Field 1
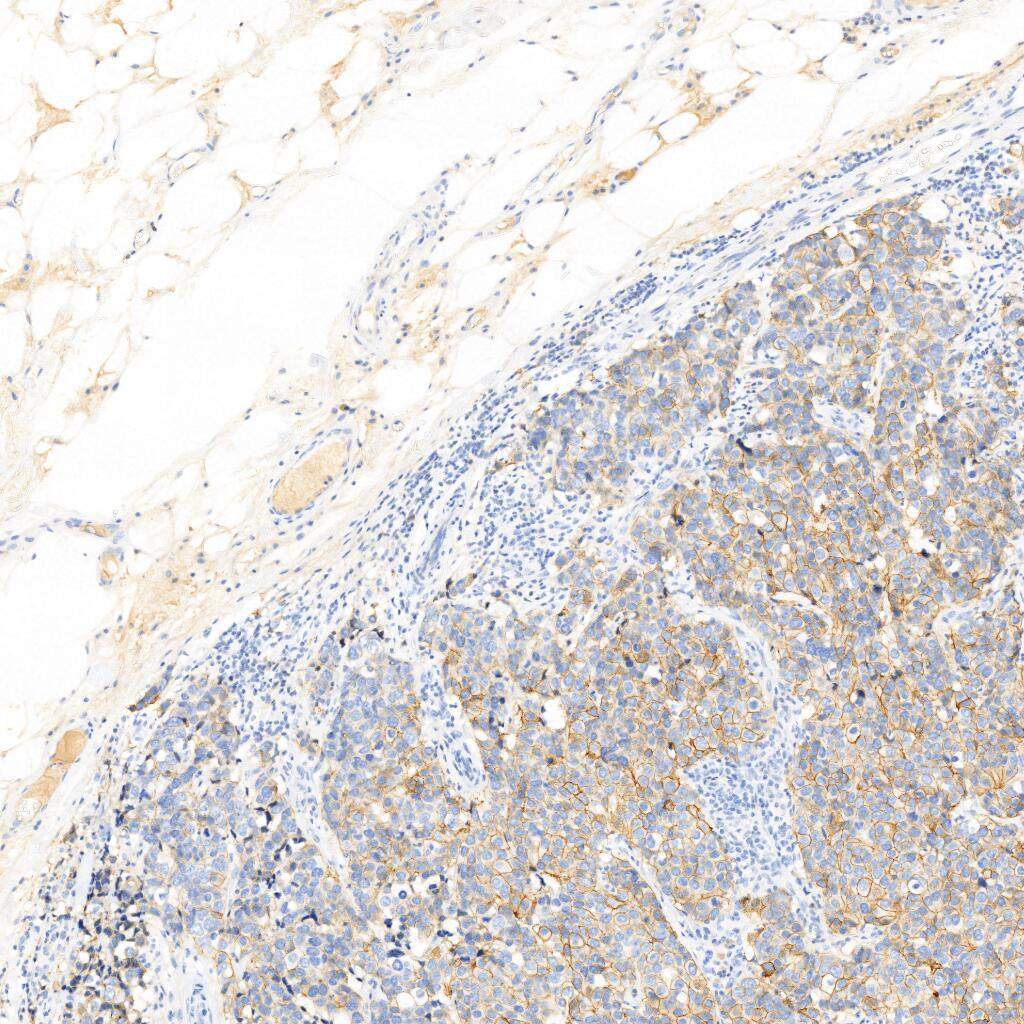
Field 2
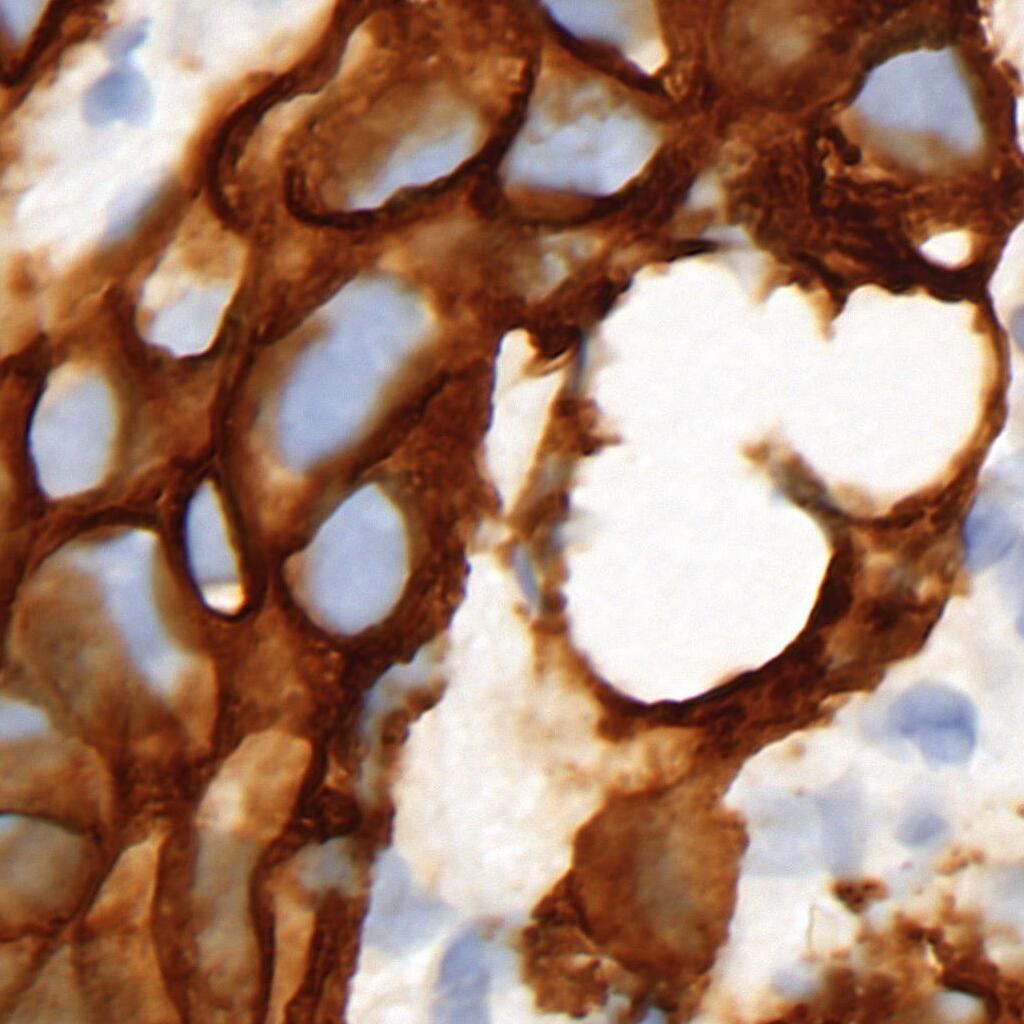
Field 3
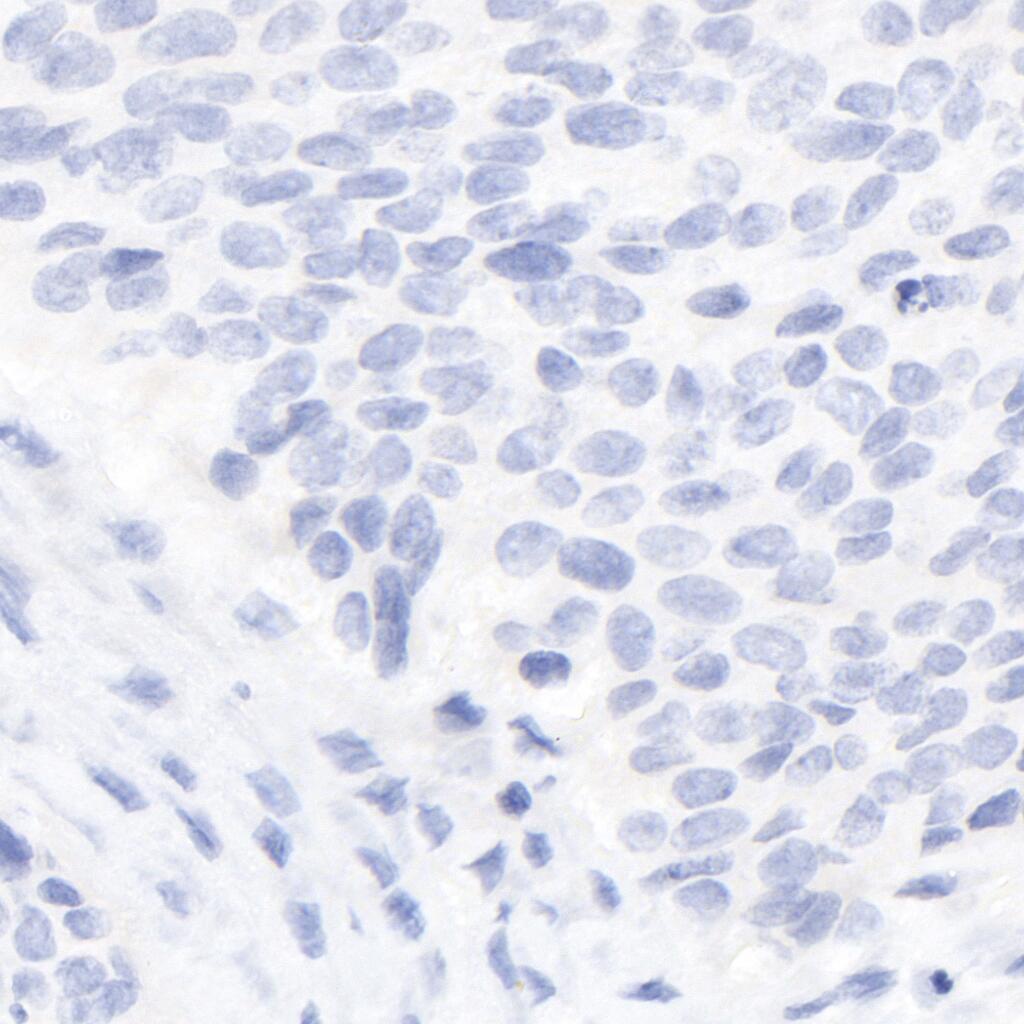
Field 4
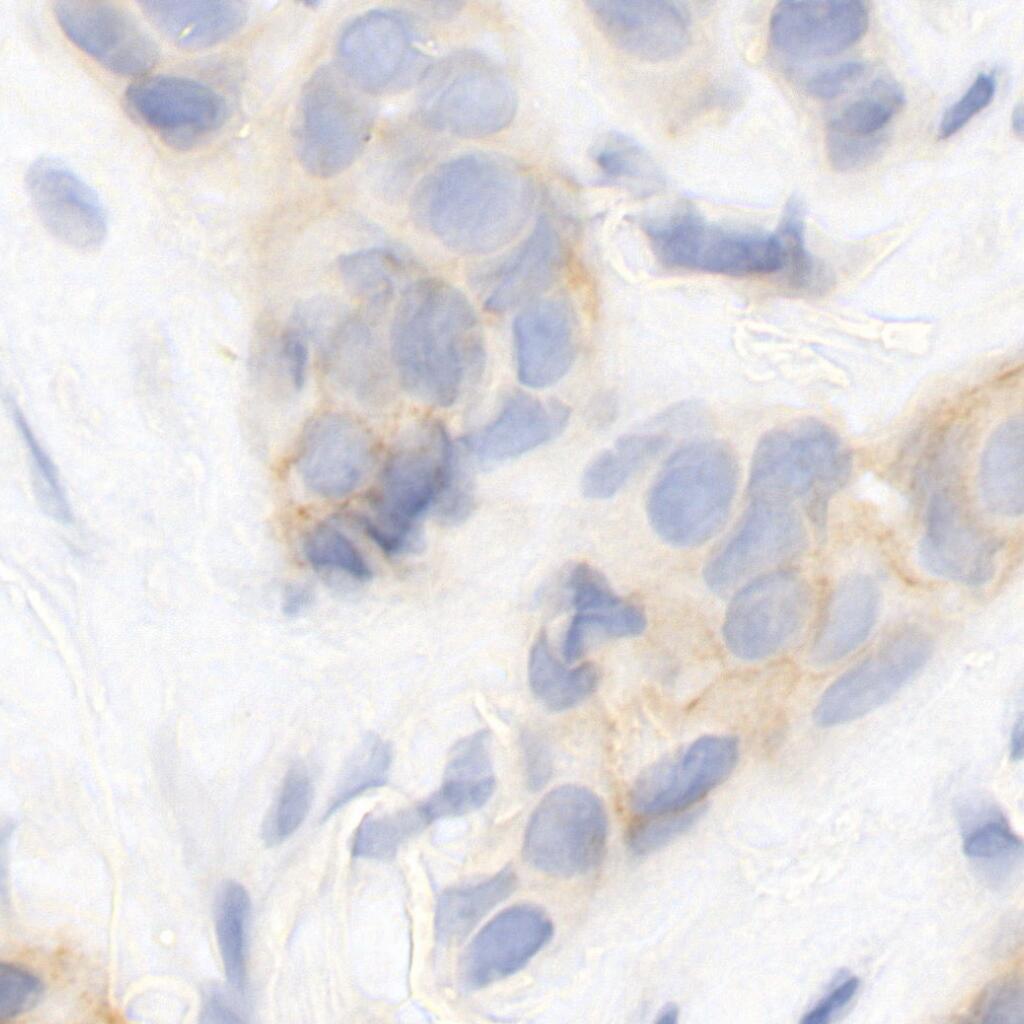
HER2 immunohistochemistry of breast cancer at high magnification.
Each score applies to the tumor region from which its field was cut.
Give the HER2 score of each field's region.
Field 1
Region's HER2 IHC score: 2+, equivocal. A patient's HER2 score is read over the whole tumor, not one field.
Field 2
Region's HER2 IHC score: 3+, positive.
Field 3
The region is negative for HER2 by immunohistochemistry (score 0).
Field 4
The region is negative for HER2 by immunohistochemistry (score 1+).